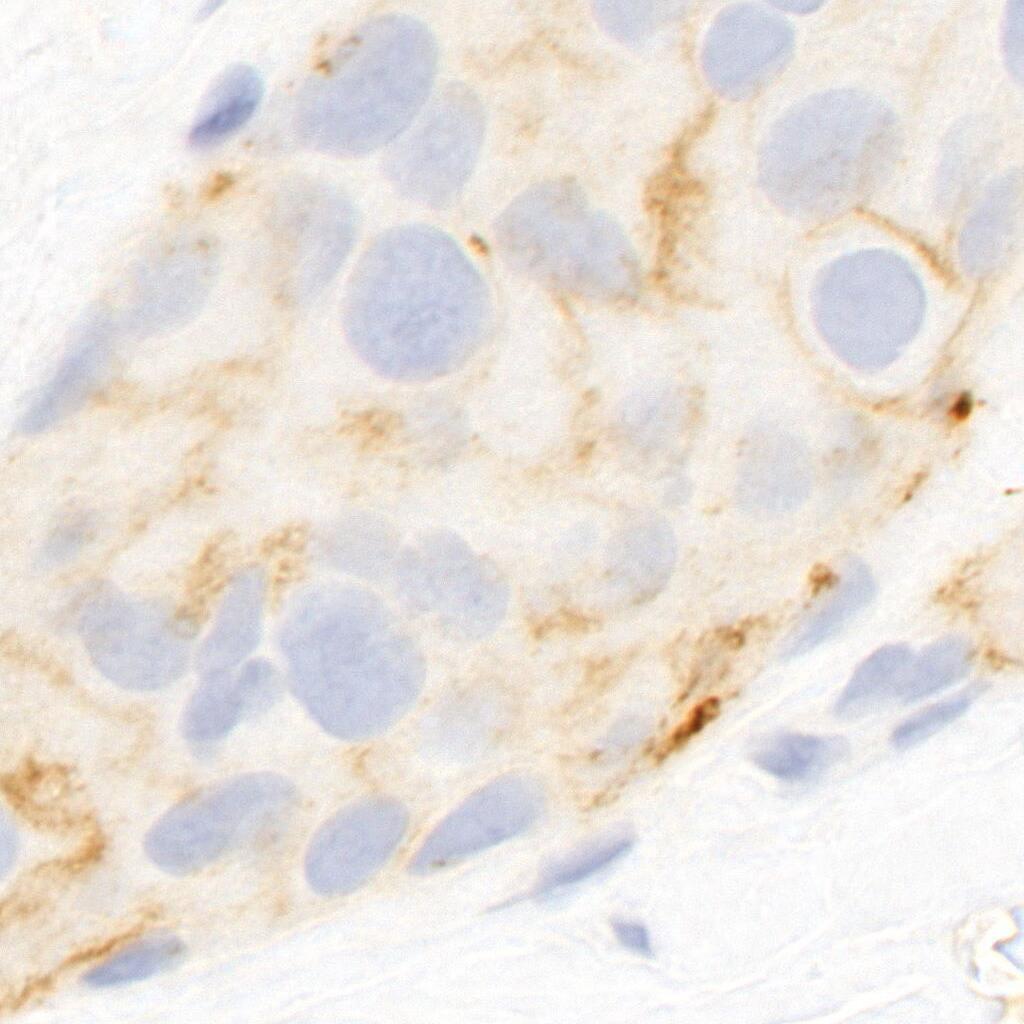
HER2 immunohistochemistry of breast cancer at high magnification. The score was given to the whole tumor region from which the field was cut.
HER2 score of the region: 1+
Interpretation: negative